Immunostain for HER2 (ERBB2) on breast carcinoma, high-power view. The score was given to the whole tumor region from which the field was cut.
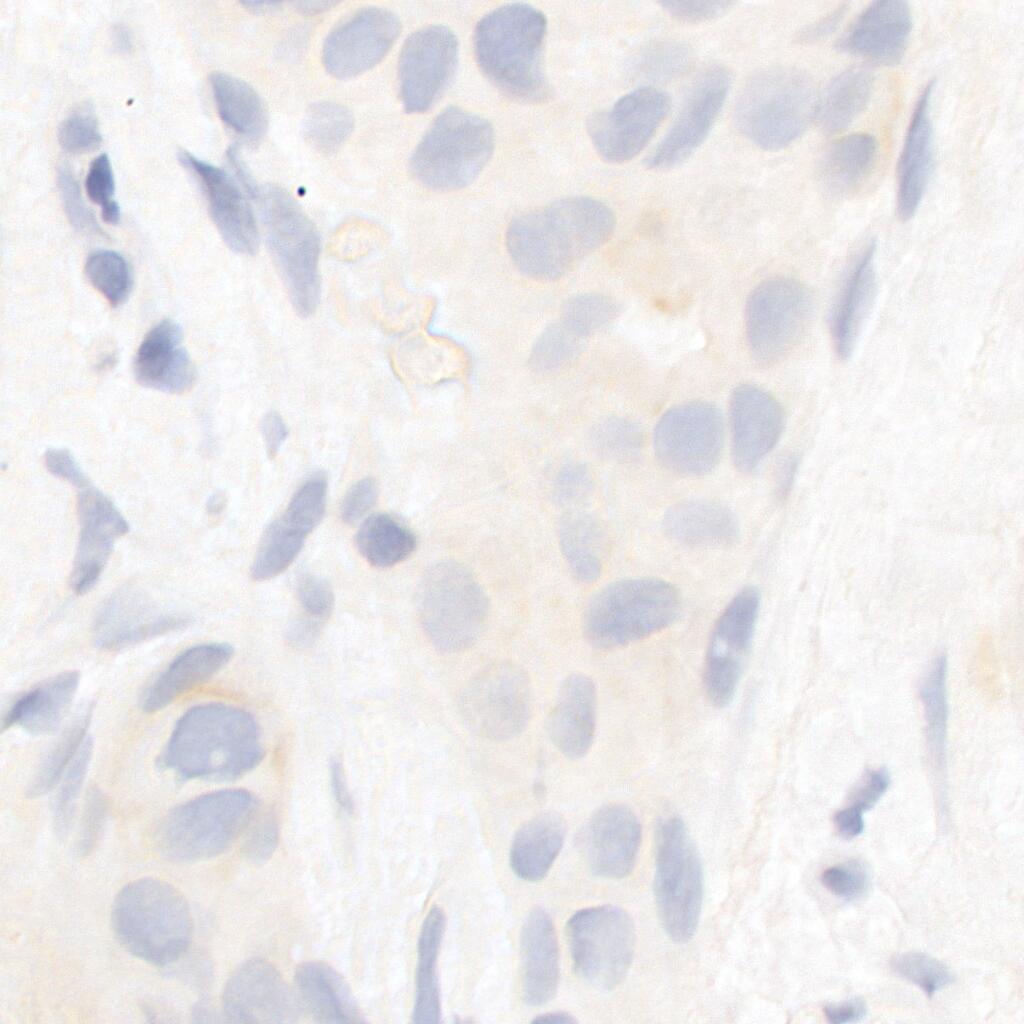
IHC score of the tumor region: 0
Interpretation: negative